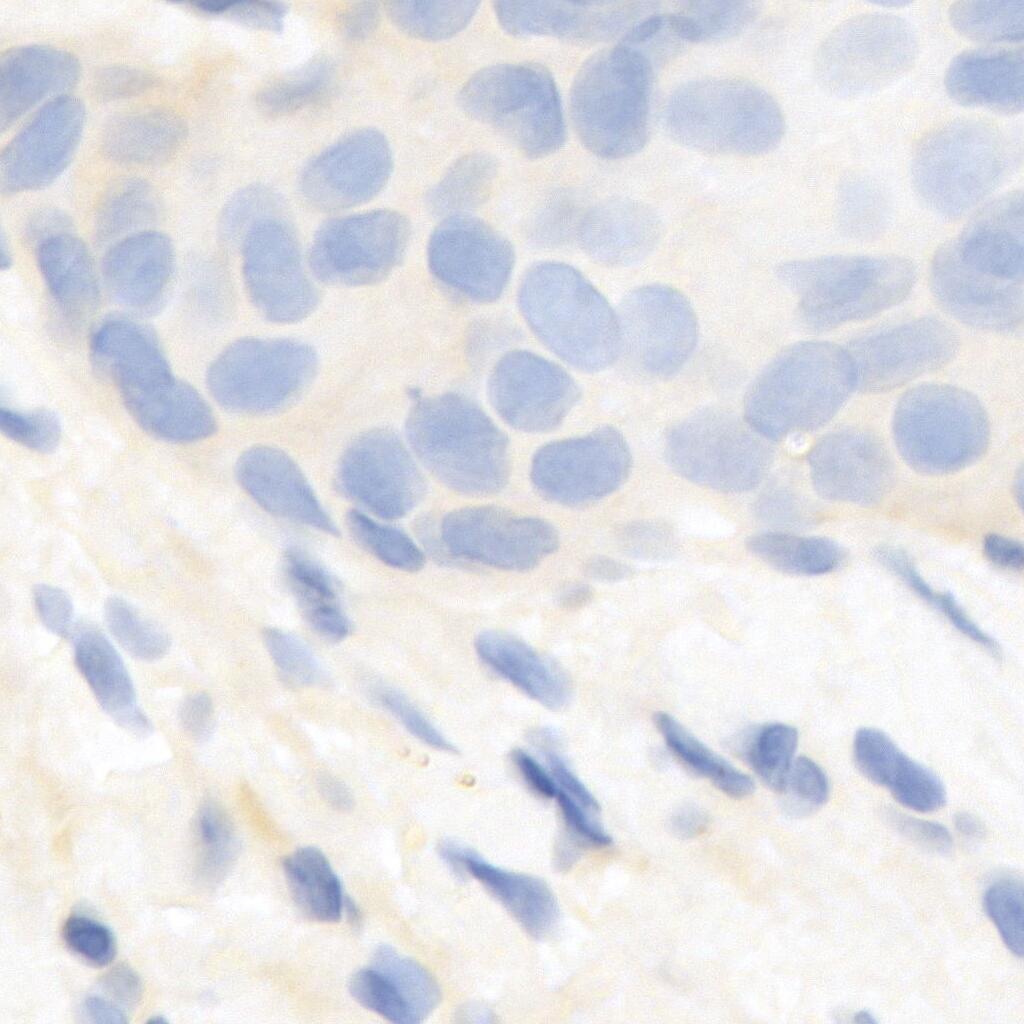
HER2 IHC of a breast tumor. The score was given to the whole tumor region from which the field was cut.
IHC score of the tumor region: 0
Interpretation: negative